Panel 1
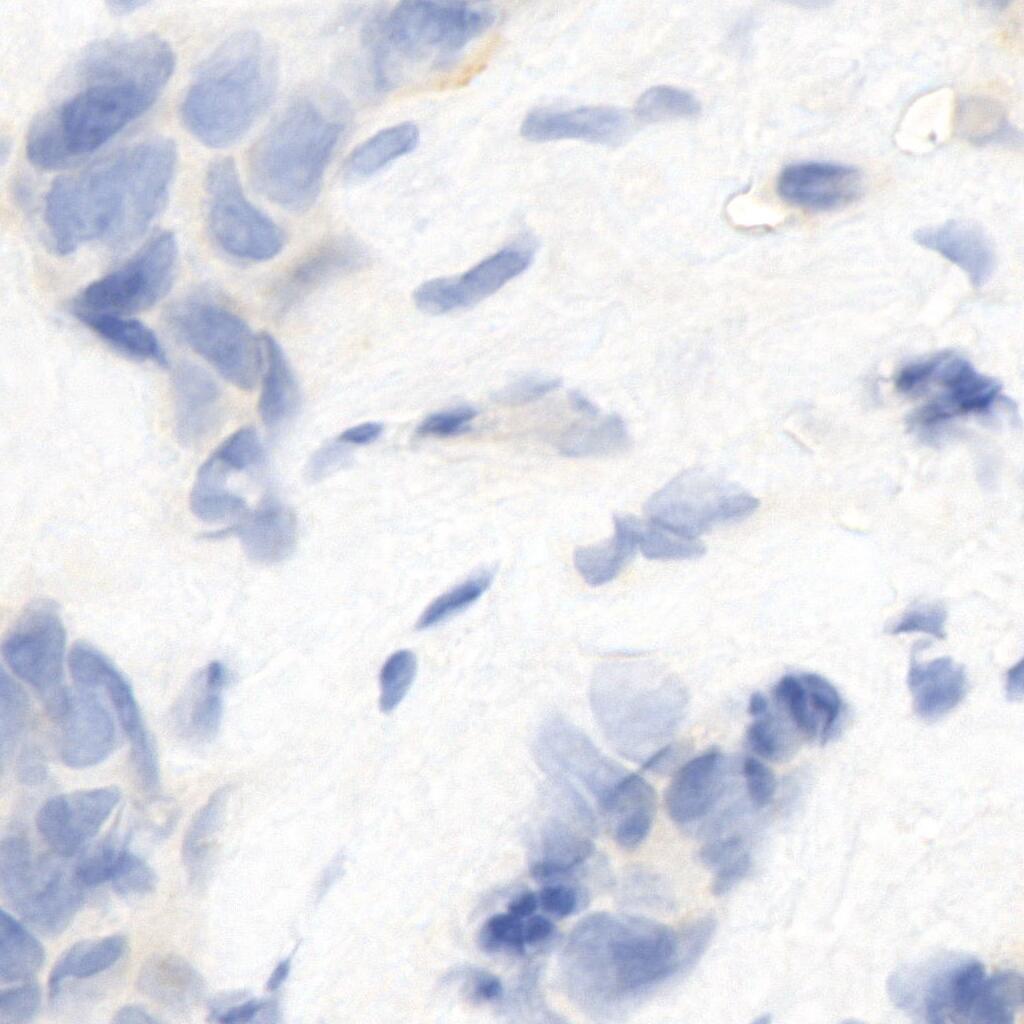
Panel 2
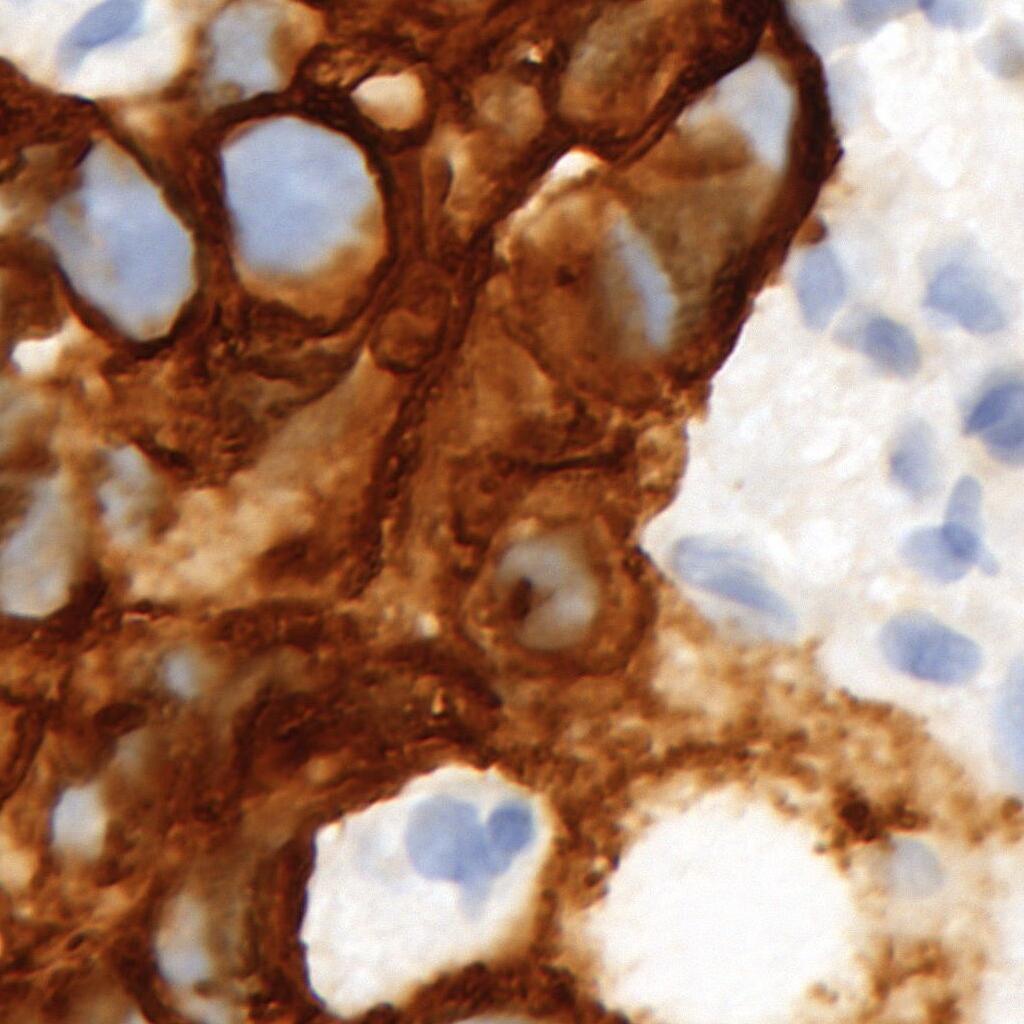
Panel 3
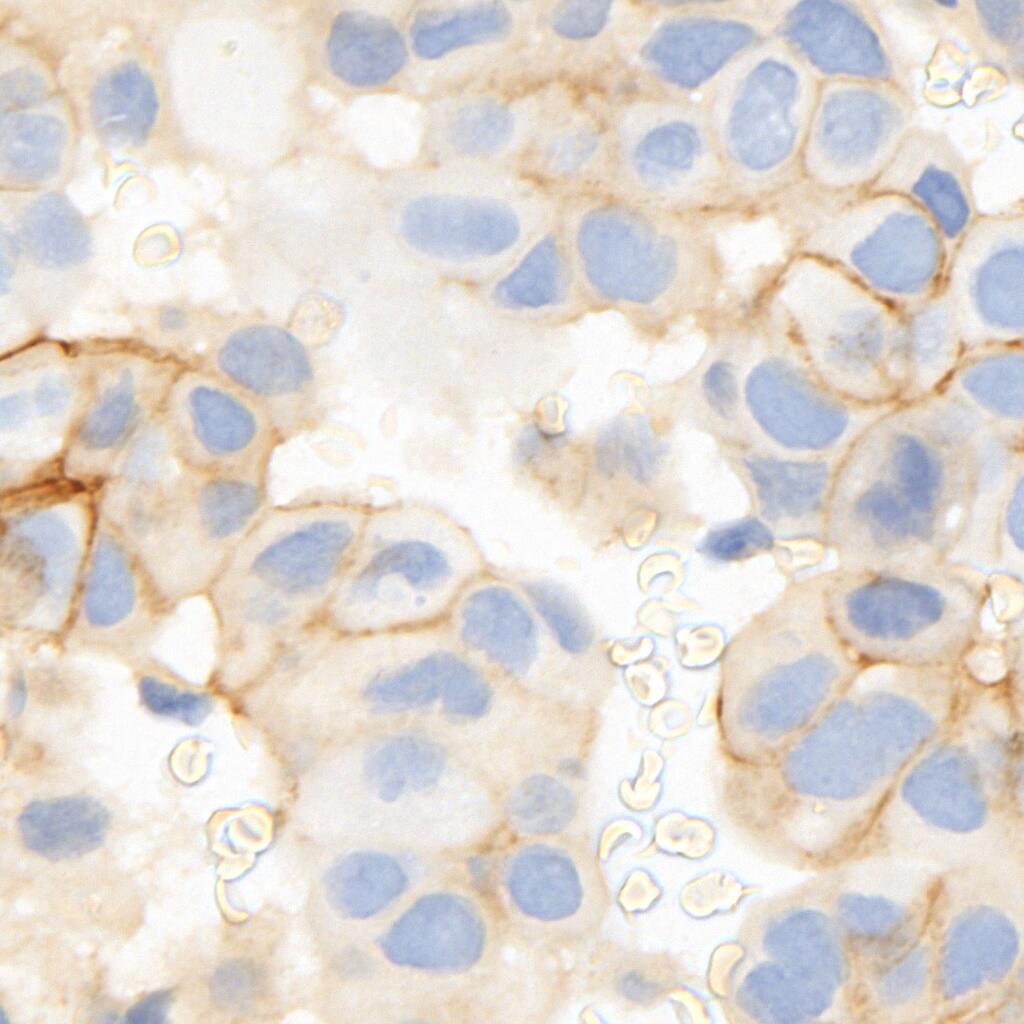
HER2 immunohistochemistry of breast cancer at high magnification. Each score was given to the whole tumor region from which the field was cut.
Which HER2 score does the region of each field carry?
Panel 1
HER2 score of the region: 0 (negative).
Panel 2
The region is positive for HER2 by immunohistochemistry (score 3+).
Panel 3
The region scores 1+, which is negative.